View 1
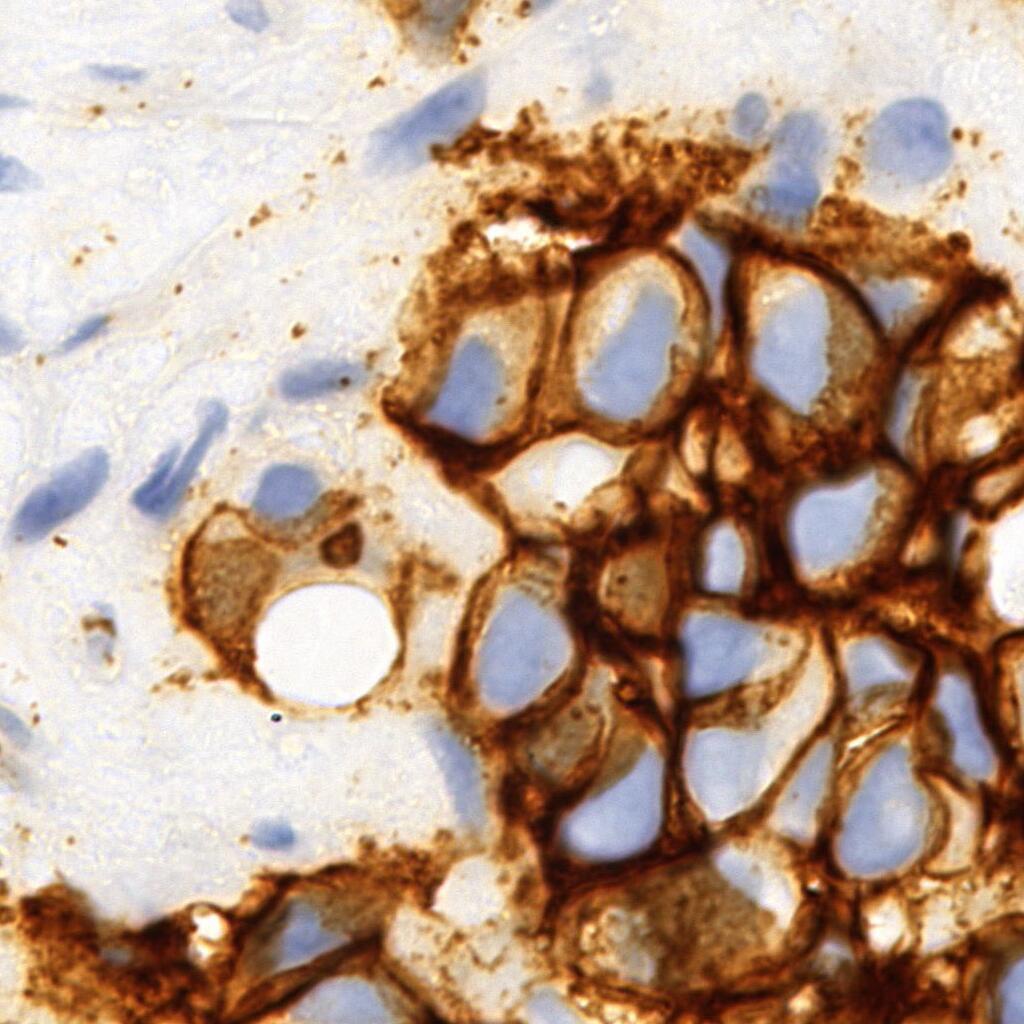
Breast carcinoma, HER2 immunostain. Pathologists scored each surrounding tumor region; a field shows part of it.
HER2 score of the region: 3+, positive. This score means strong, complete circumferential membrane staining in more than 10% of tumor cells.
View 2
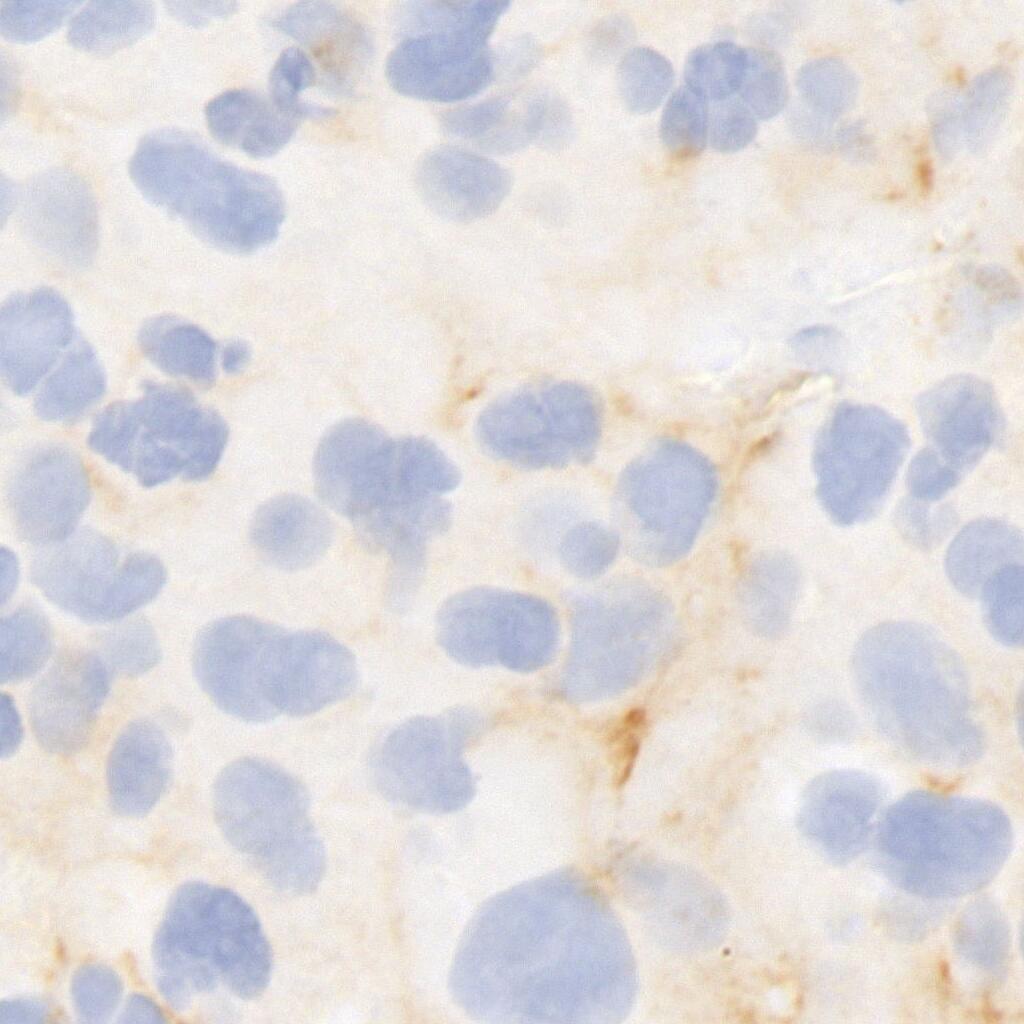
HER2 score of the region: 1+, negative. This score means faint or weak, incomplete membrane staining.
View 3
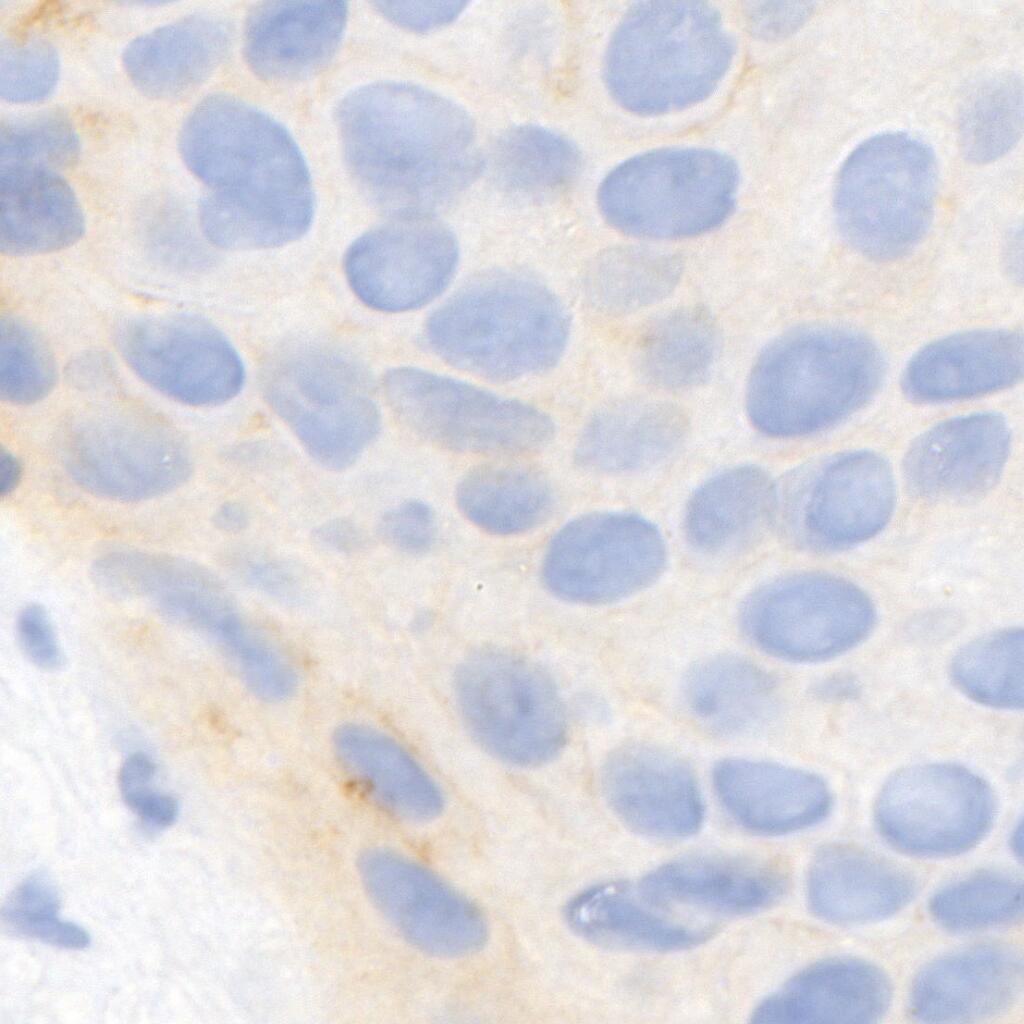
The region scores 0, which is negative.